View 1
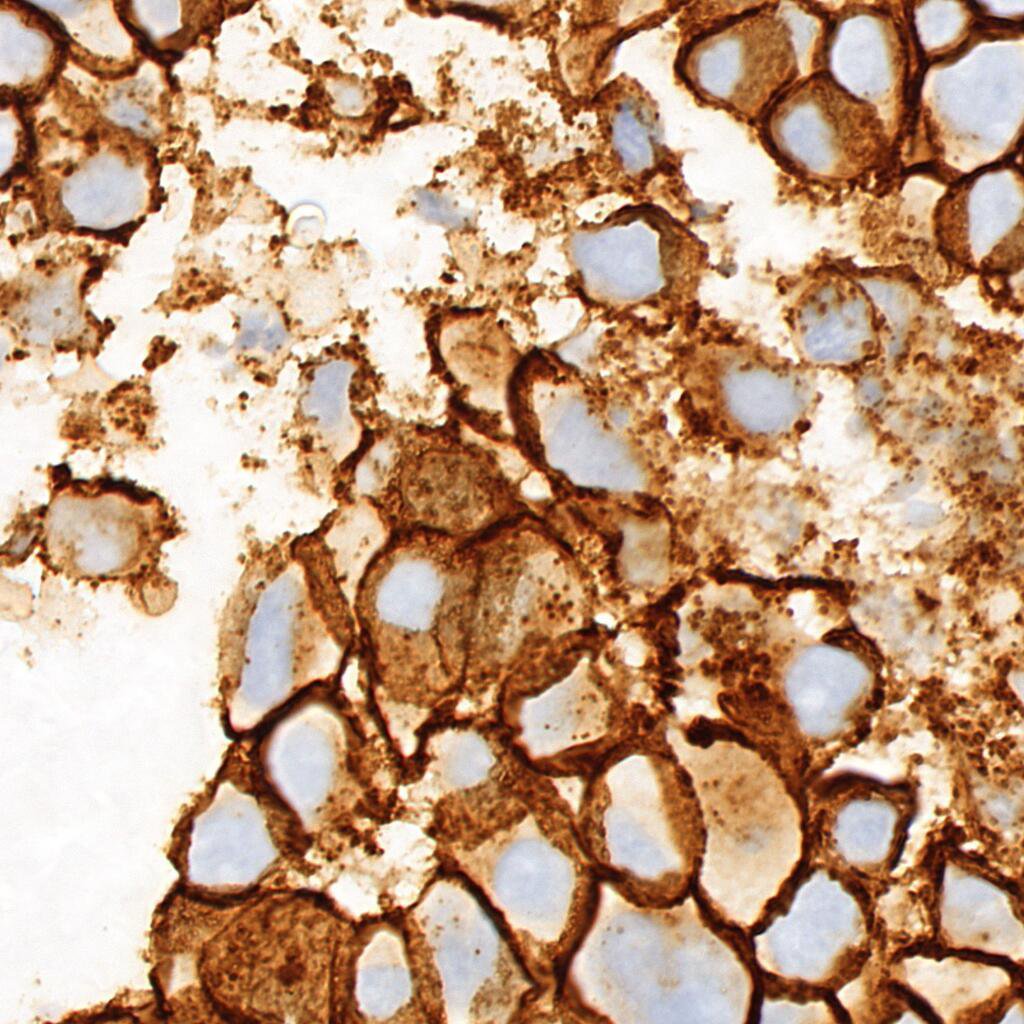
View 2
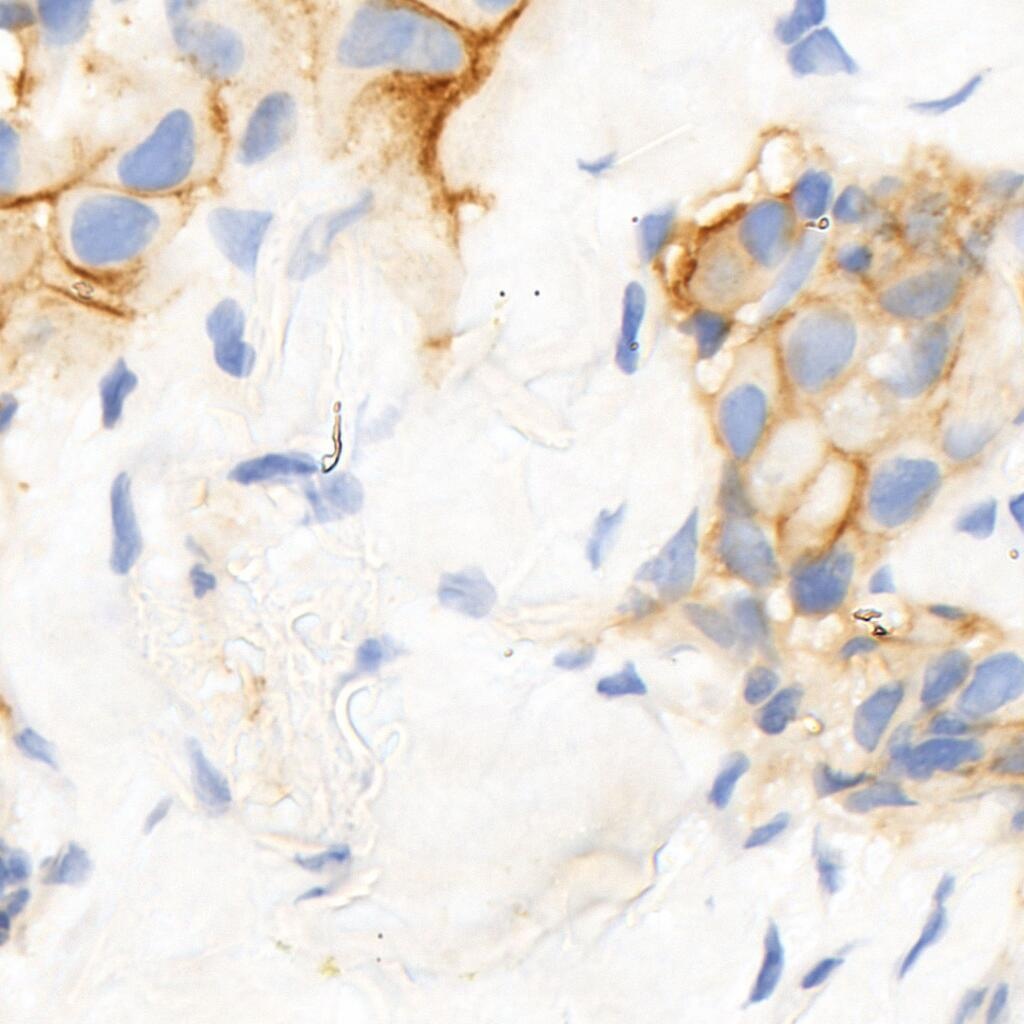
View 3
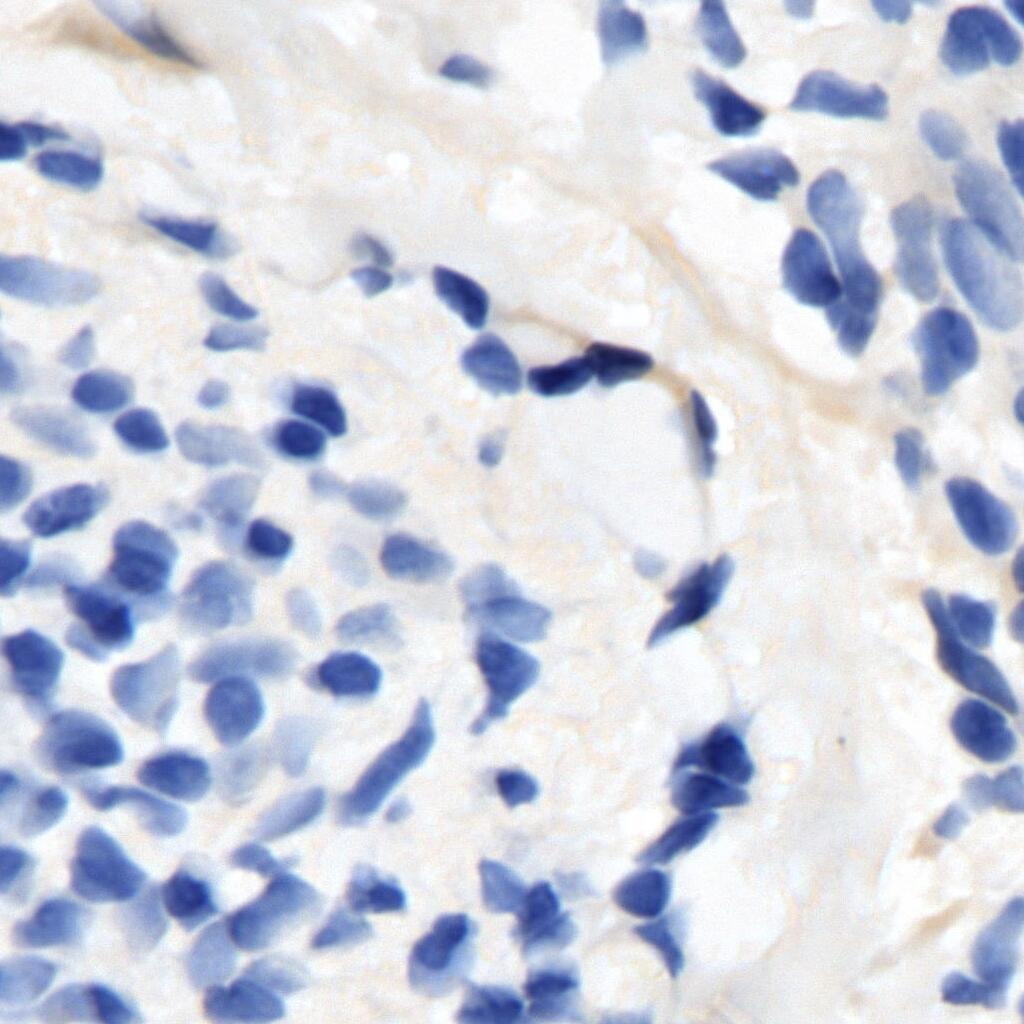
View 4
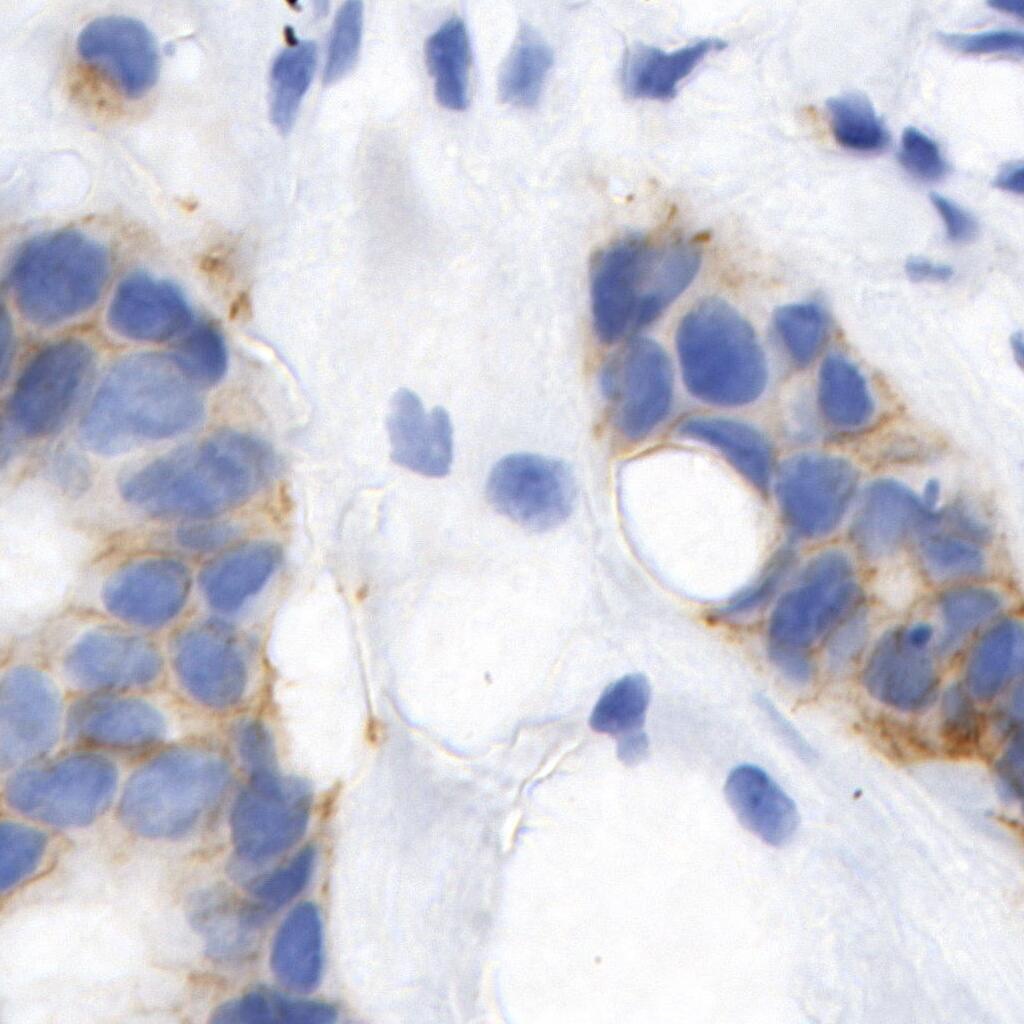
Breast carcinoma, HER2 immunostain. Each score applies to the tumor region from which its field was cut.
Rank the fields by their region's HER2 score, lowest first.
View 3 (0), View 4 (1+), View 2 (2+), View 1 (3+).
View 1: positive.
View 2: equivocal.
View 3: negative.
View 4: negative.